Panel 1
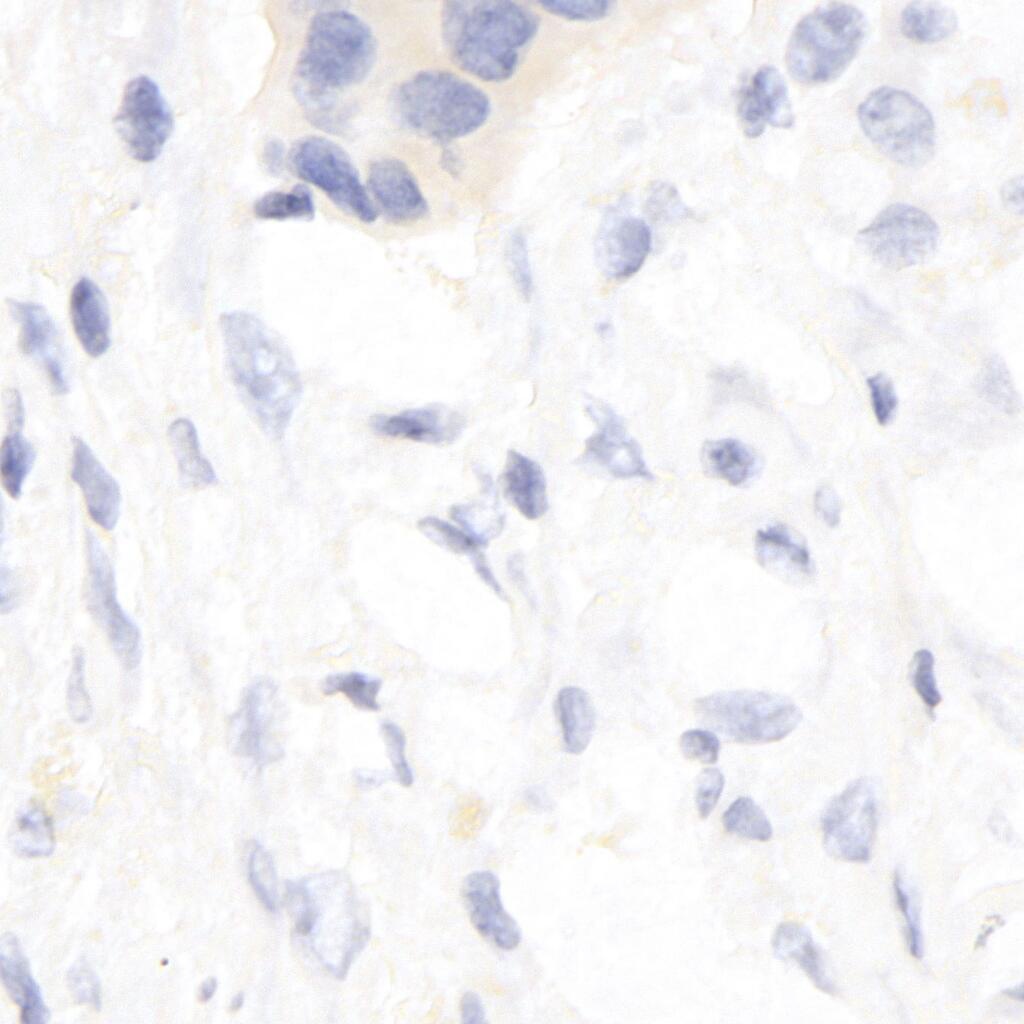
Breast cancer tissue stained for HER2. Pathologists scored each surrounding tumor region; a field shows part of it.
{"region_her2_score": "0", "interpretation": "negative"}
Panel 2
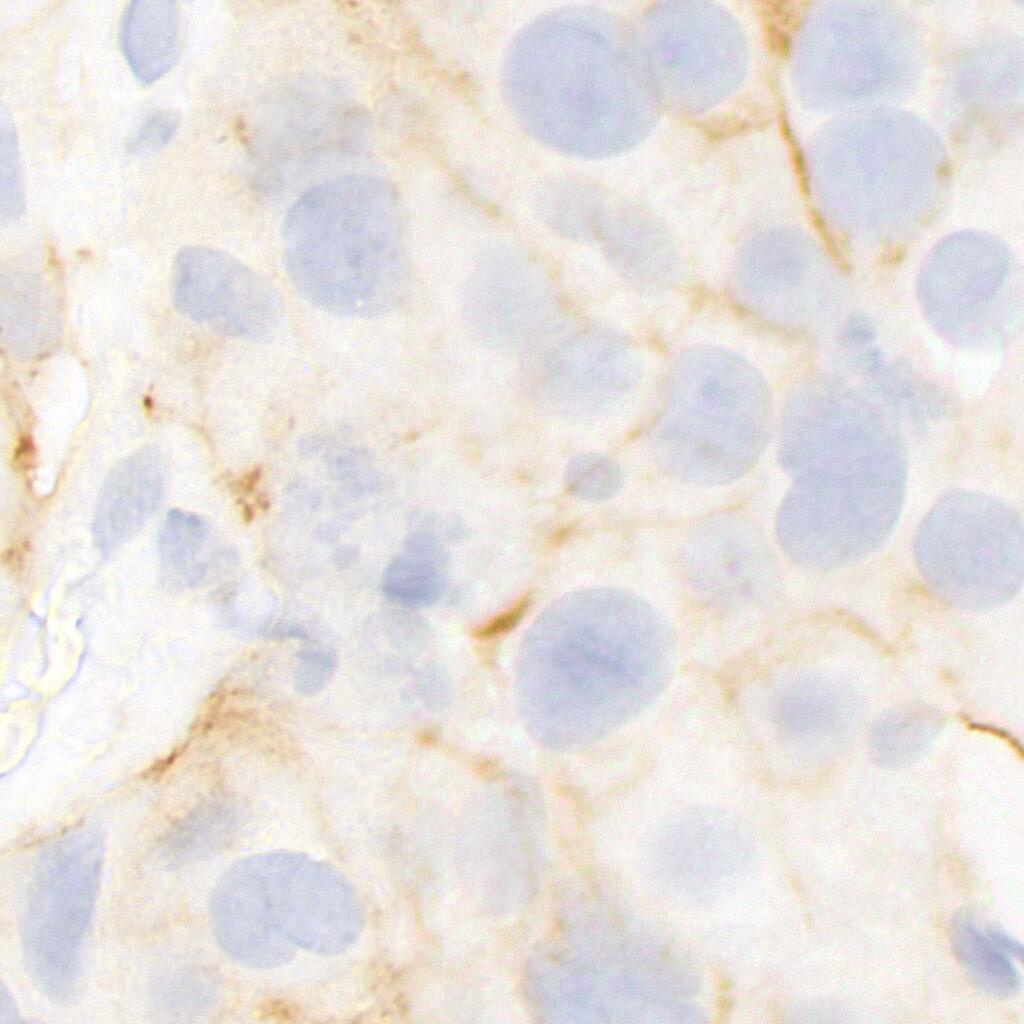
{"region_her2_ihc_score": "1+", "interpretation": "negative"}